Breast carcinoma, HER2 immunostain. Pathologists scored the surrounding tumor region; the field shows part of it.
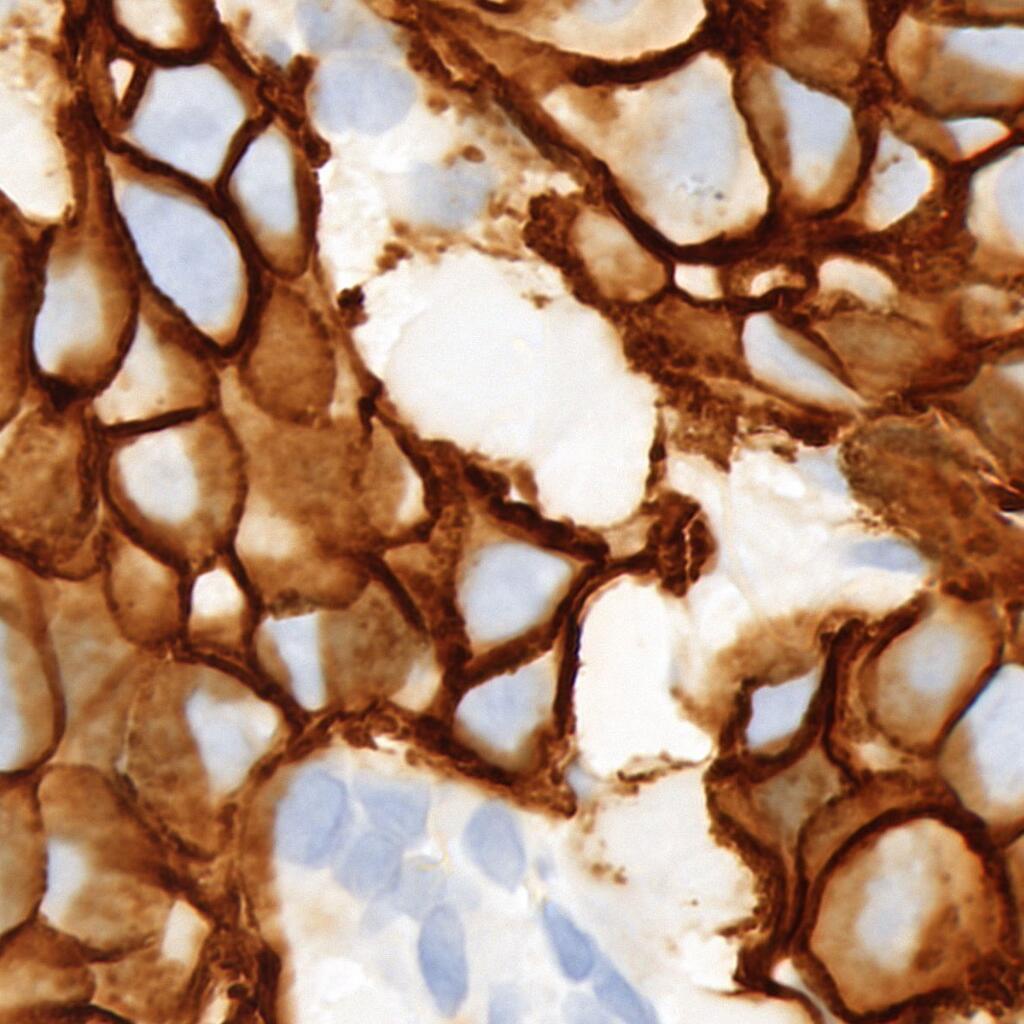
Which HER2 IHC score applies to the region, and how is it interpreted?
IHC score of the tumor region: 3+, positive. This score means intense, complete circumferential membrane staining in over 10% of tumor cells. A patient's HER2 score is read over the whole tumor, not one field.